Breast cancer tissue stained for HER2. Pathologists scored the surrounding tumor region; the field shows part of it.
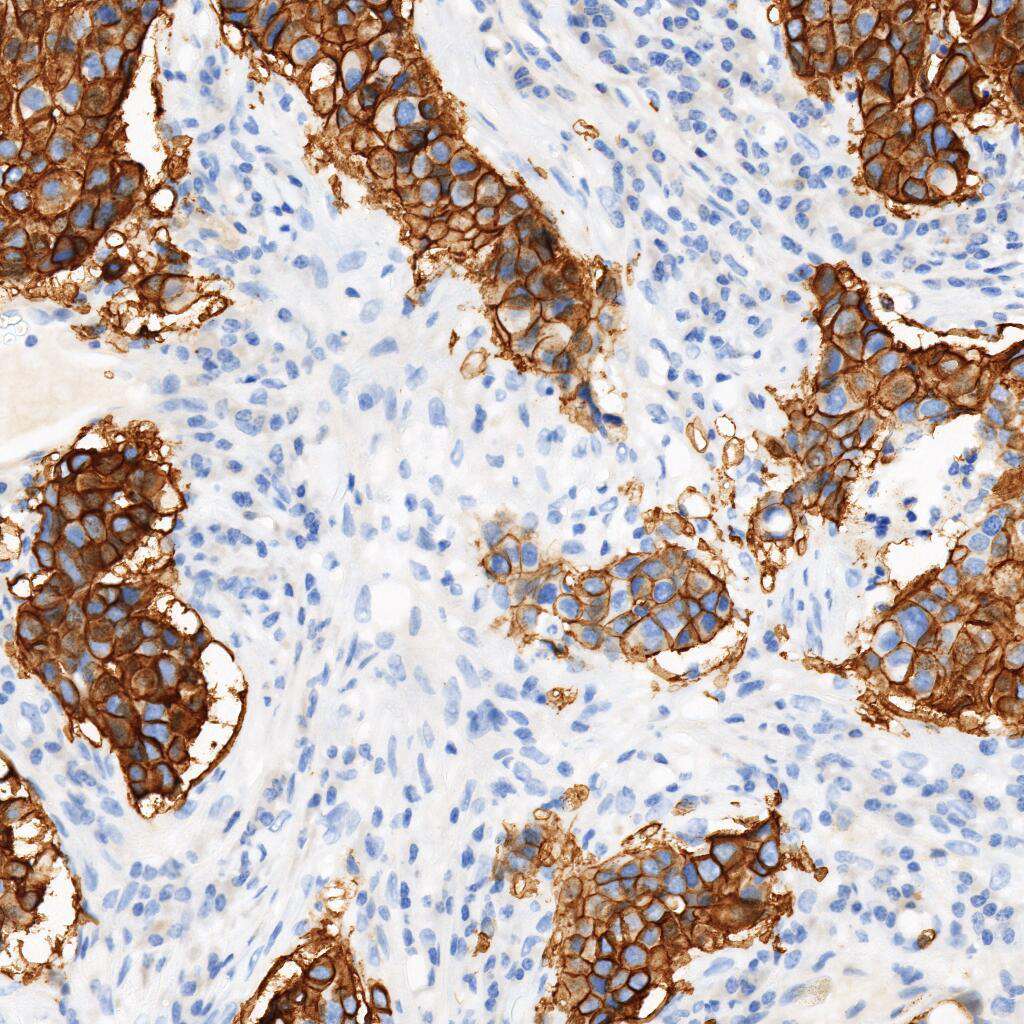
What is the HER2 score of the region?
HER2 score of the region: 3+ (positive). A patient's HER2 score is read over the whole tumor, not one field.